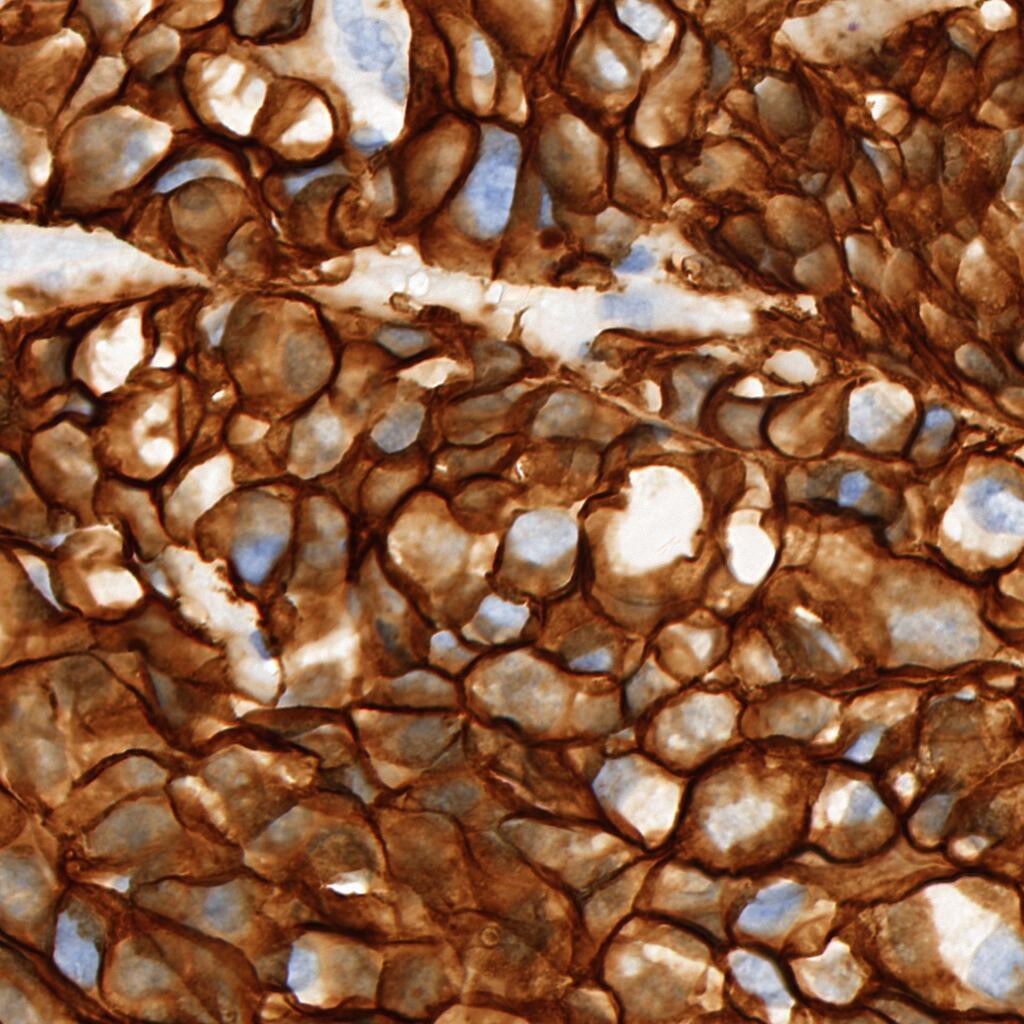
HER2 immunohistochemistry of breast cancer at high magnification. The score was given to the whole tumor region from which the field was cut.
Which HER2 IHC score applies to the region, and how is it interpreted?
IHC score of the tumor region: 3+ (positive).